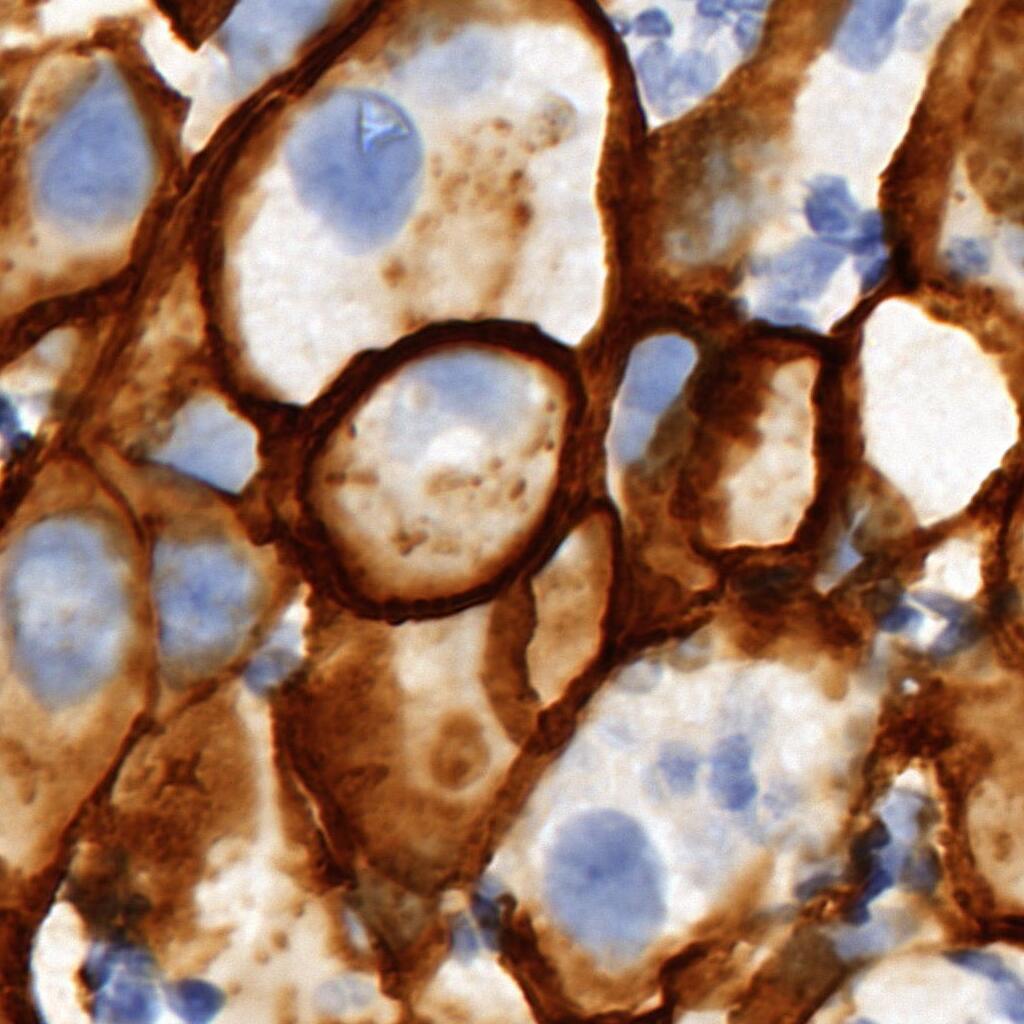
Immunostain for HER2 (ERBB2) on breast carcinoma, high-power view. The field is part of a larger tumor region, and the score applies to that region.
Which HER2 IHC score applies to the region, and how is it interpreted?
IHC score of the tumor region: 3+ (positive).